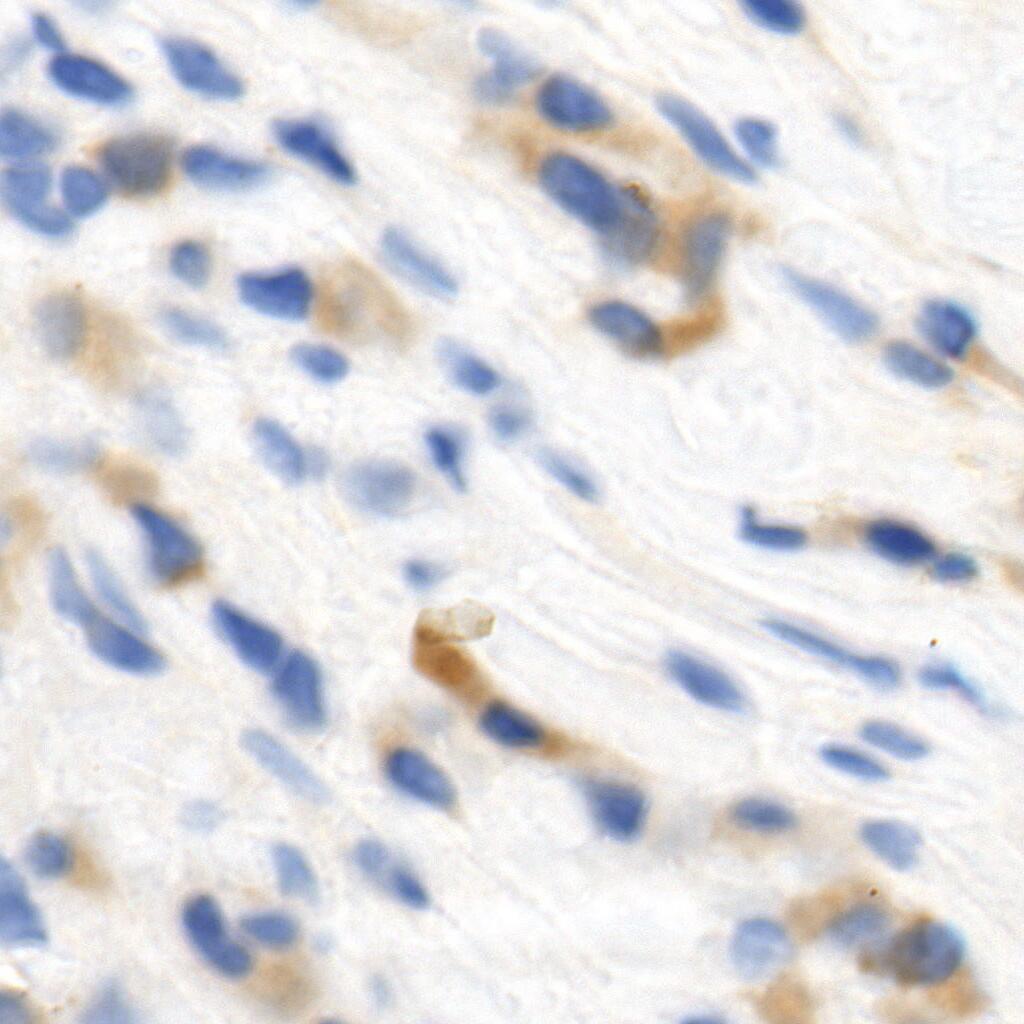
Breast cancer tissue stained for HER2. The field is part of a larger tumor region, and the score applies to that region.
Region's HER2 IHC score: 0
Interpretation: negative